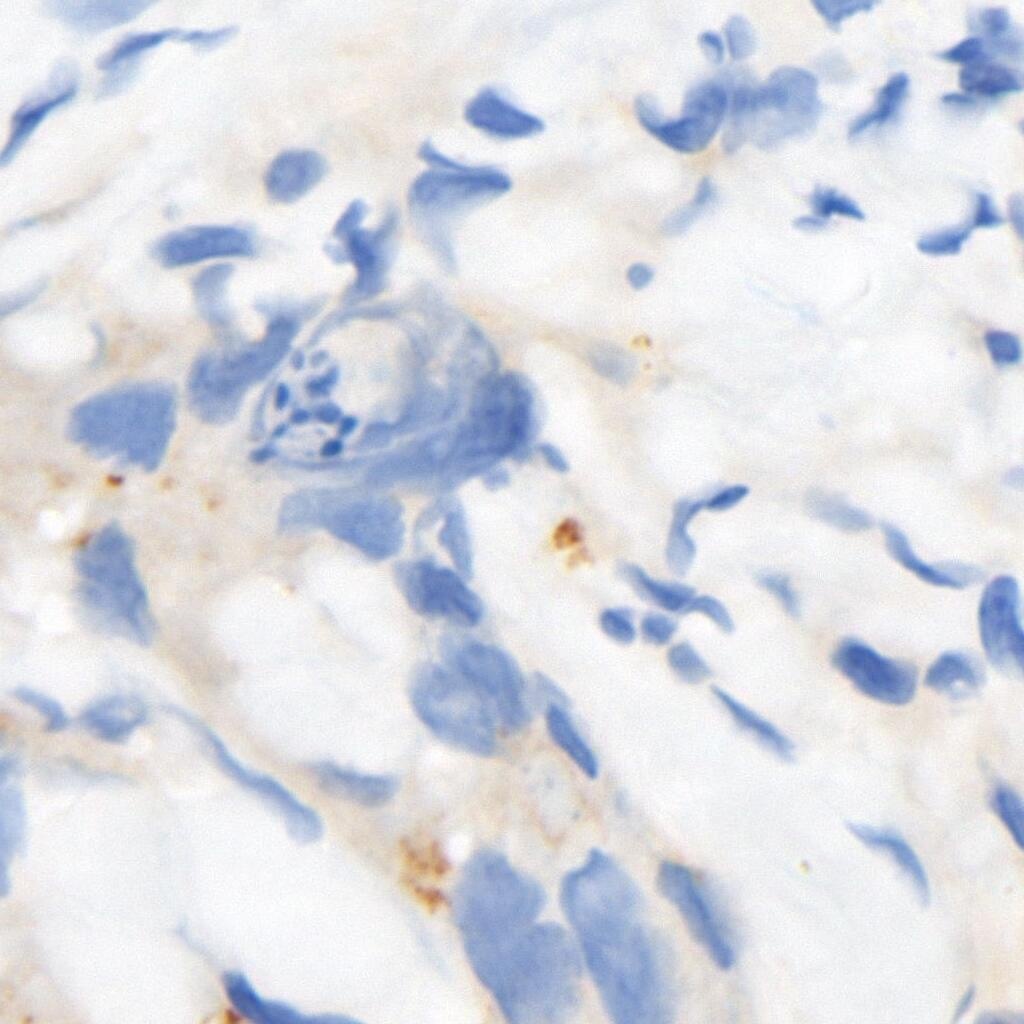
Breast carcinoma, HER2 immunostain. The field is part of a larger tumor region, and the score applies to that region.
IHC score of the tumor region: 0
Interpretation: negative